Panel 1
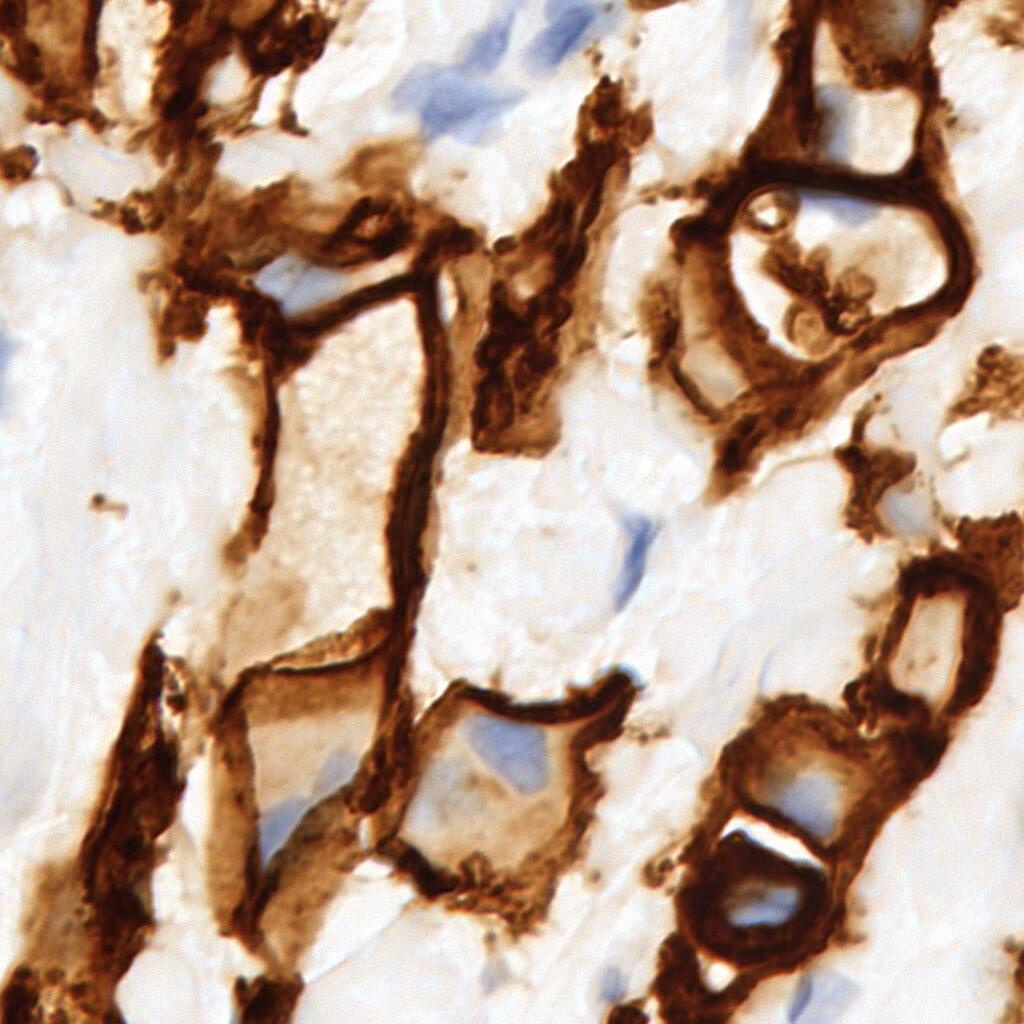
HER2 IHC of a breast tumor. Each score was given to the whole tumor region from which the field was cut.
The region scores 3+, a score defined as strong, complete circumferential membrane staining in more than 10% of tumor cells. The result is positive.
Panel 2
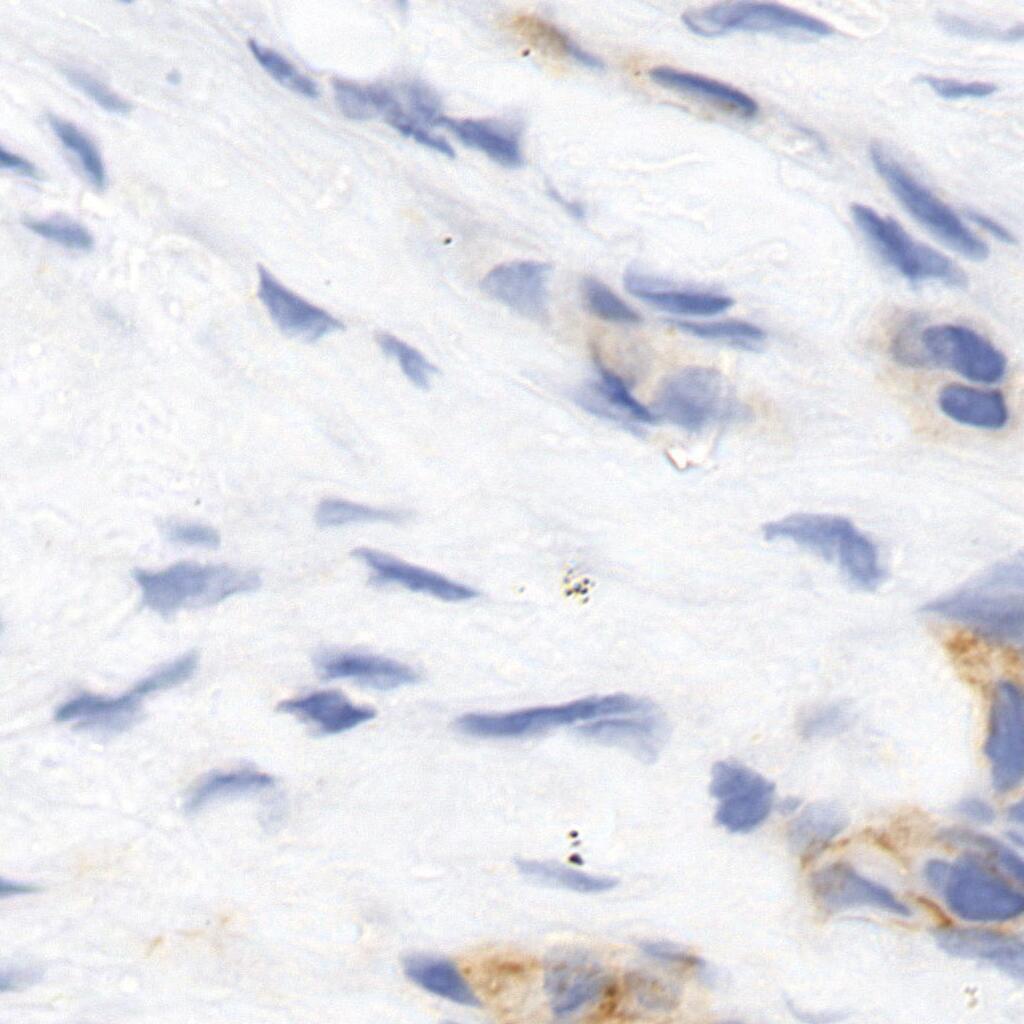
The region scores 1+, which is negative.